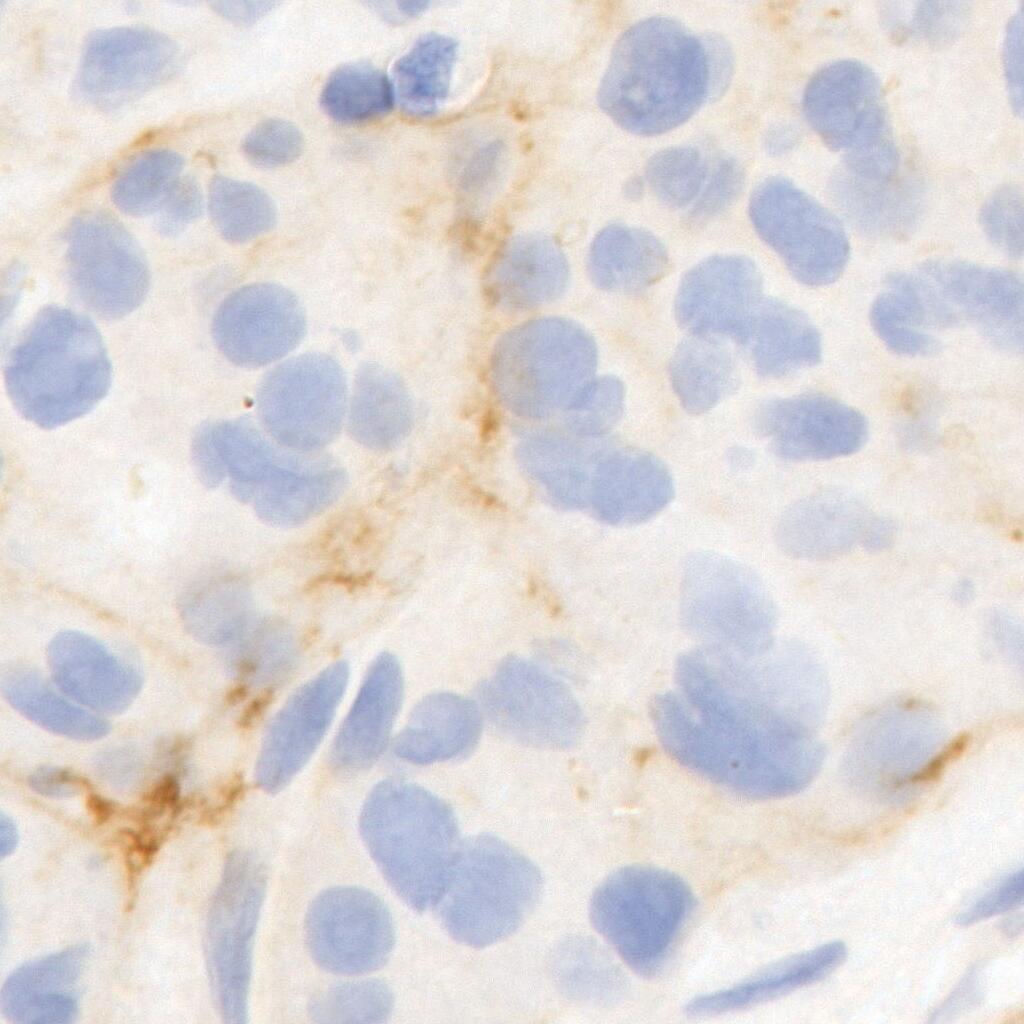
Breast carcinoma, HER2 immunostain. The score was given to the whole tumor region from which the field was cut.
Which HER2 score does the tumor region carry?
Region's HER2 IHC score: 1+, negative. A patient's HER2 score is read over the whole tumor, not one field.